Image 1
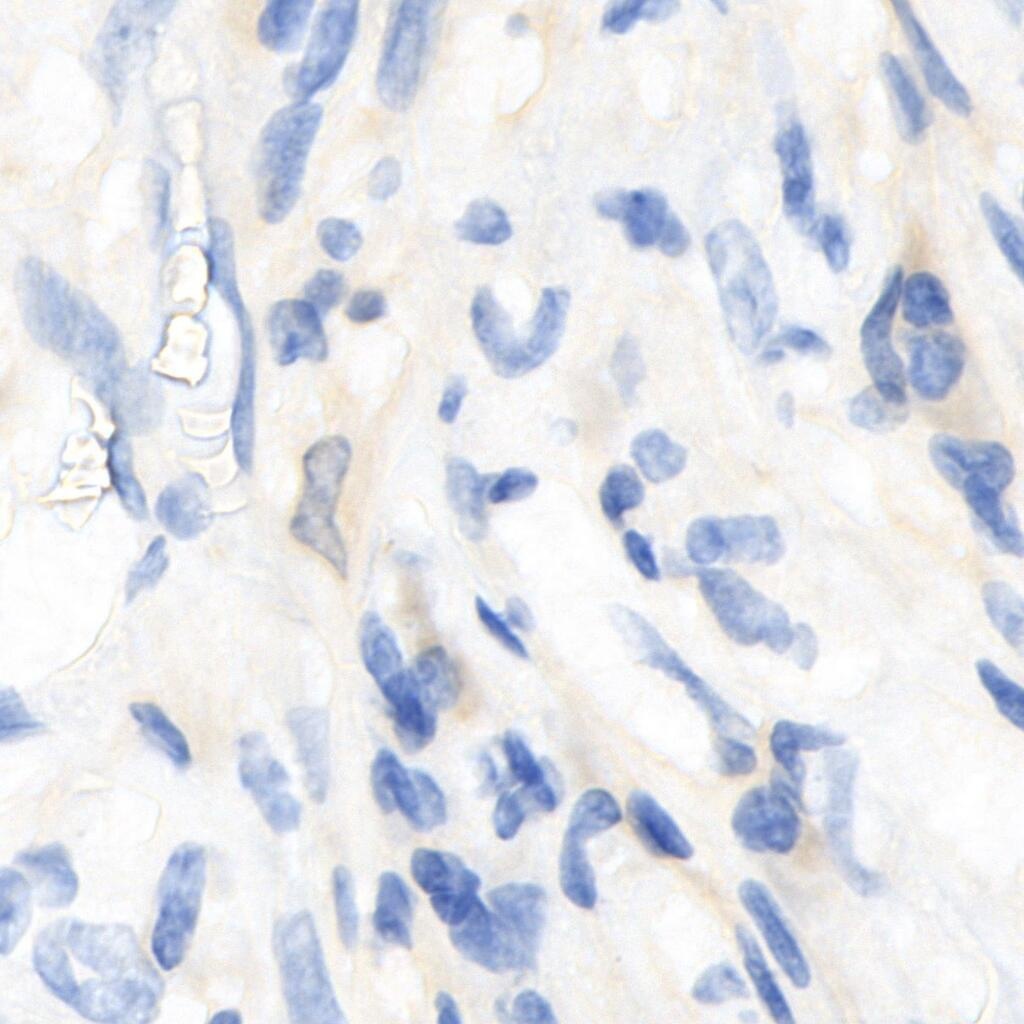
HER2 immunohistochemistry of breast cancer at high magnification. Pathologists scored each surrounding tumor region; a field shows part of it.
The region is negative for HER2 by immunohistochemistry (score 0). One field does not decide a patient's score, which is read over all tumor cells in the specimen.
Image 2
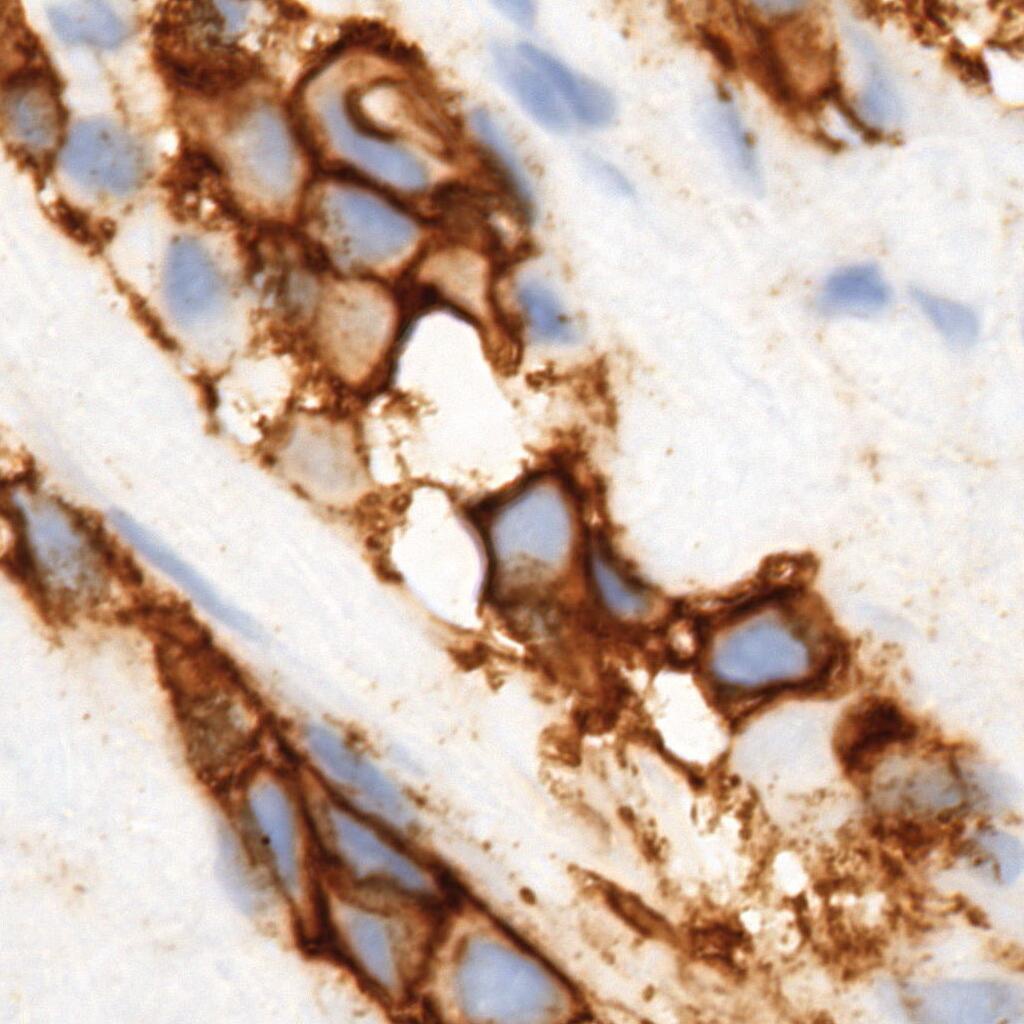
Region's HER2 IHC score: 3+ (positive).
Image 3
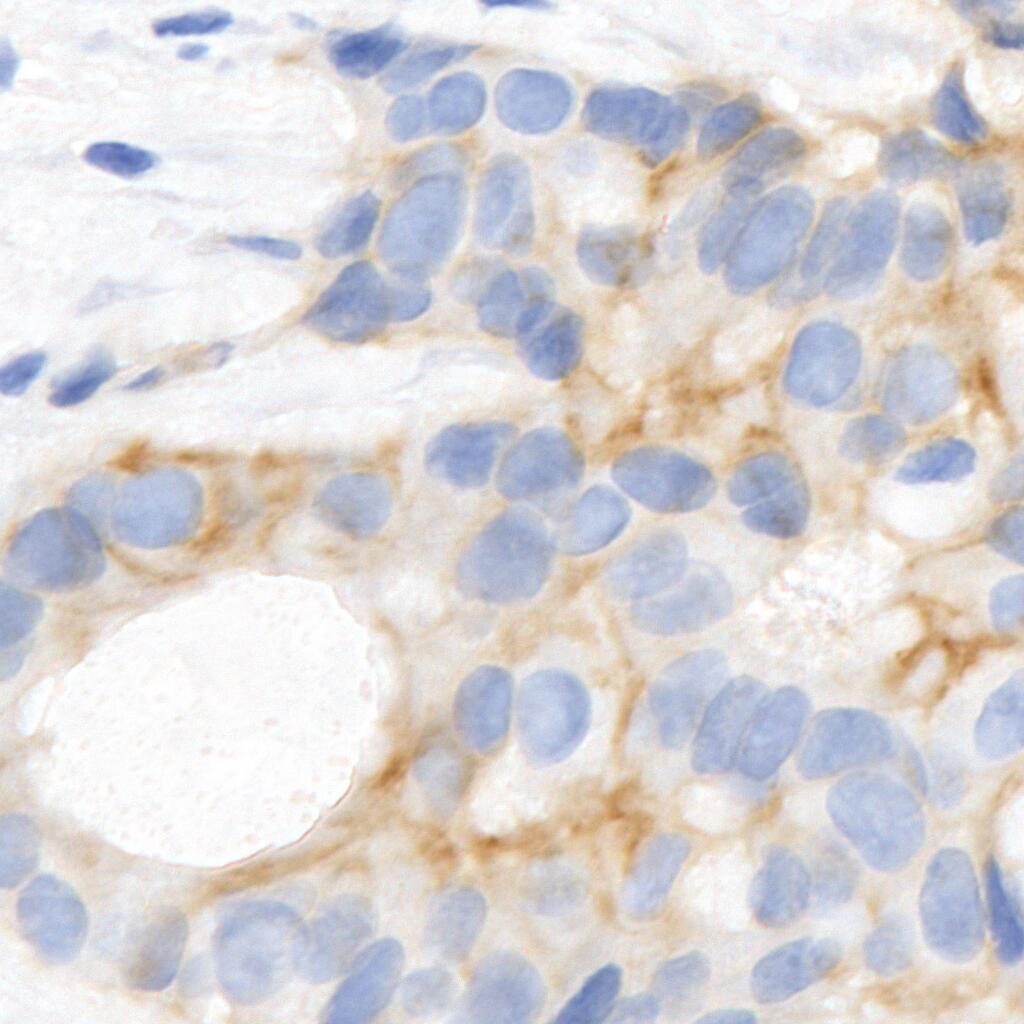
IHC score of the tumor region: 1+, negative.
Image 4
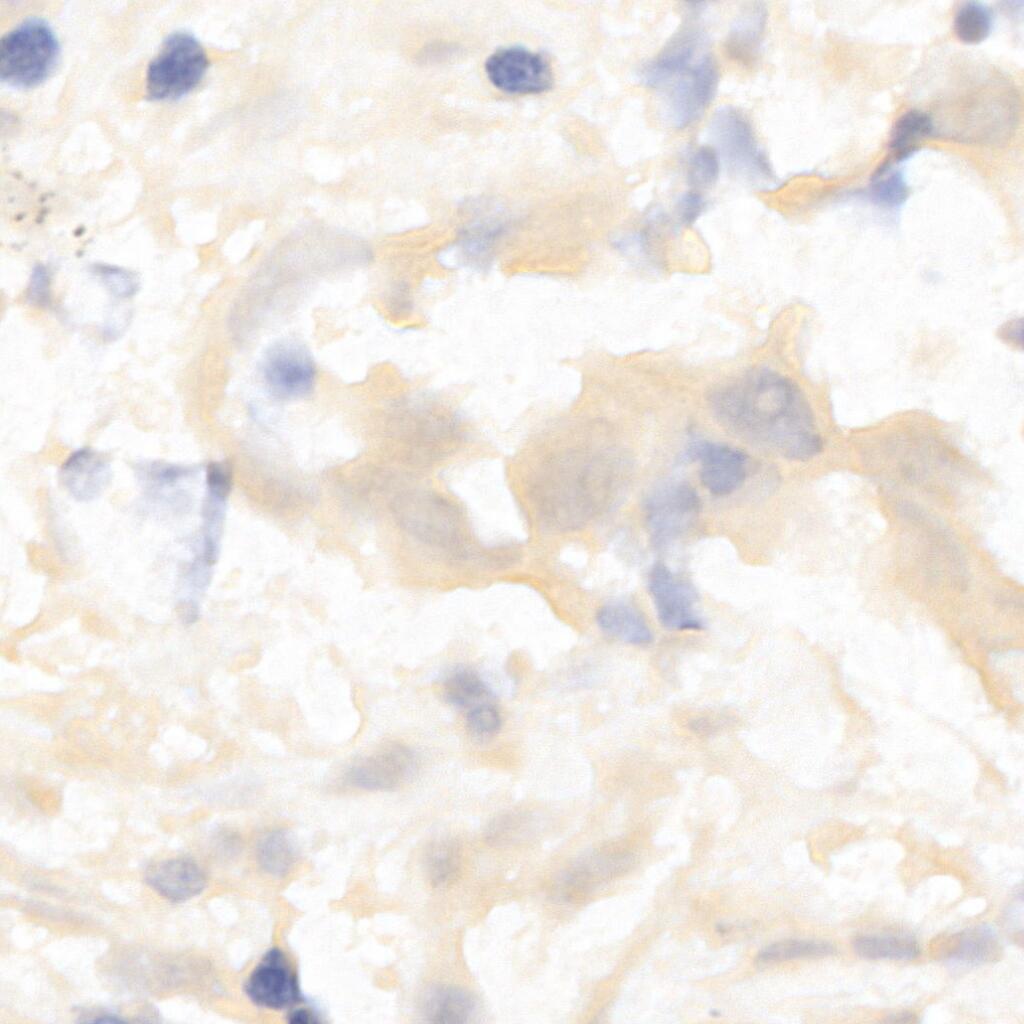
HER2 score of the region: 0, negative.